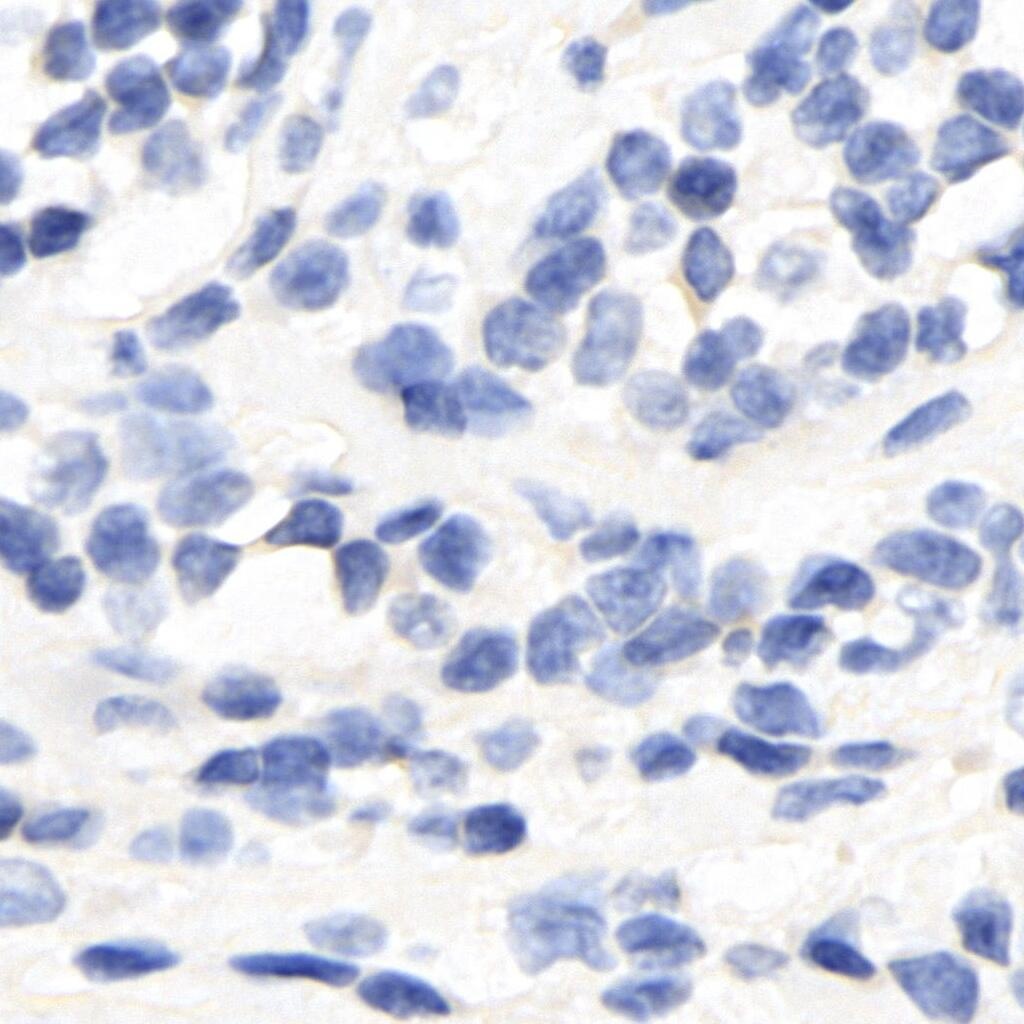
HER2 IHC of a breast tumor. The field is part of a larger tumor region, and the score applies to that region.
The region is negative for HER2 by immunohistochemistry (score 0).